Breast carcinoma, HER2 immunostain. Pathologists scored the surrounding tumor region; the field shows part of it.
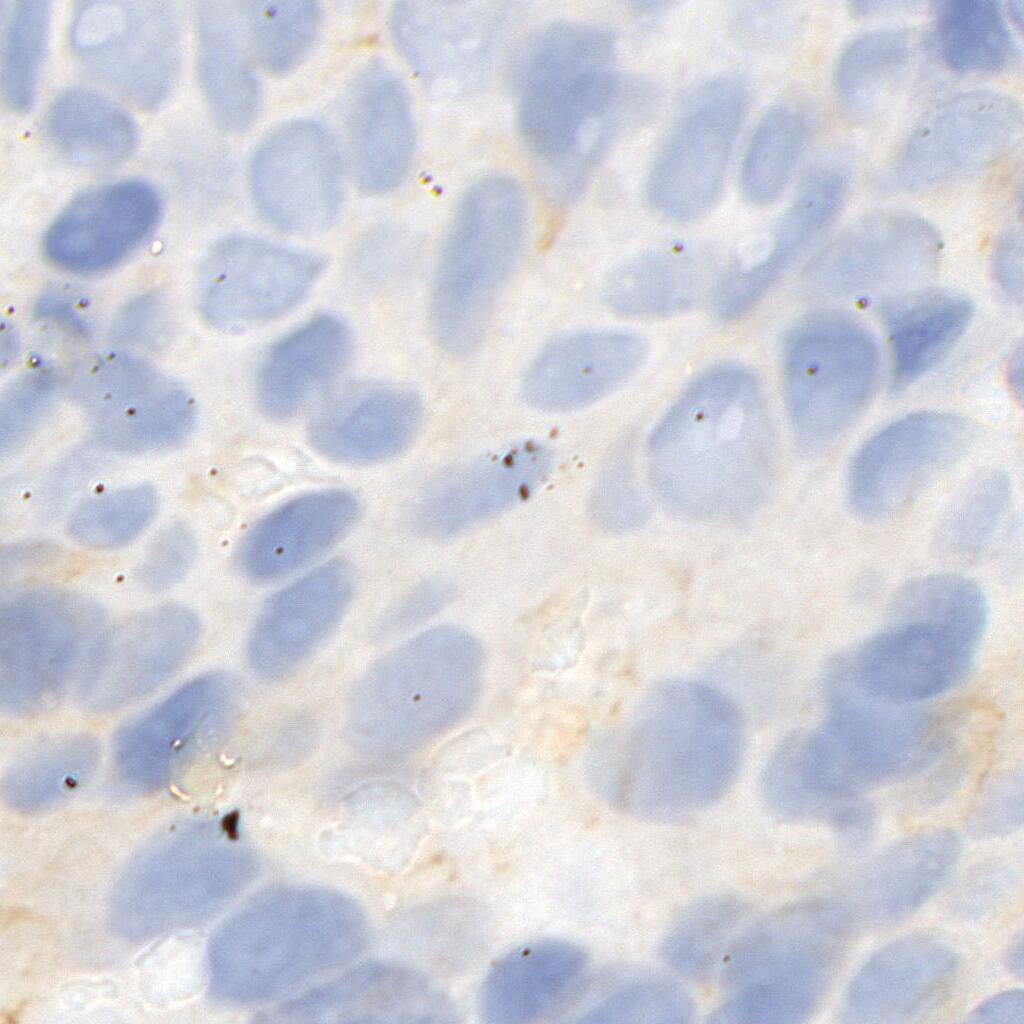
IHC score of the tumor region: 0
Interpretation: negative